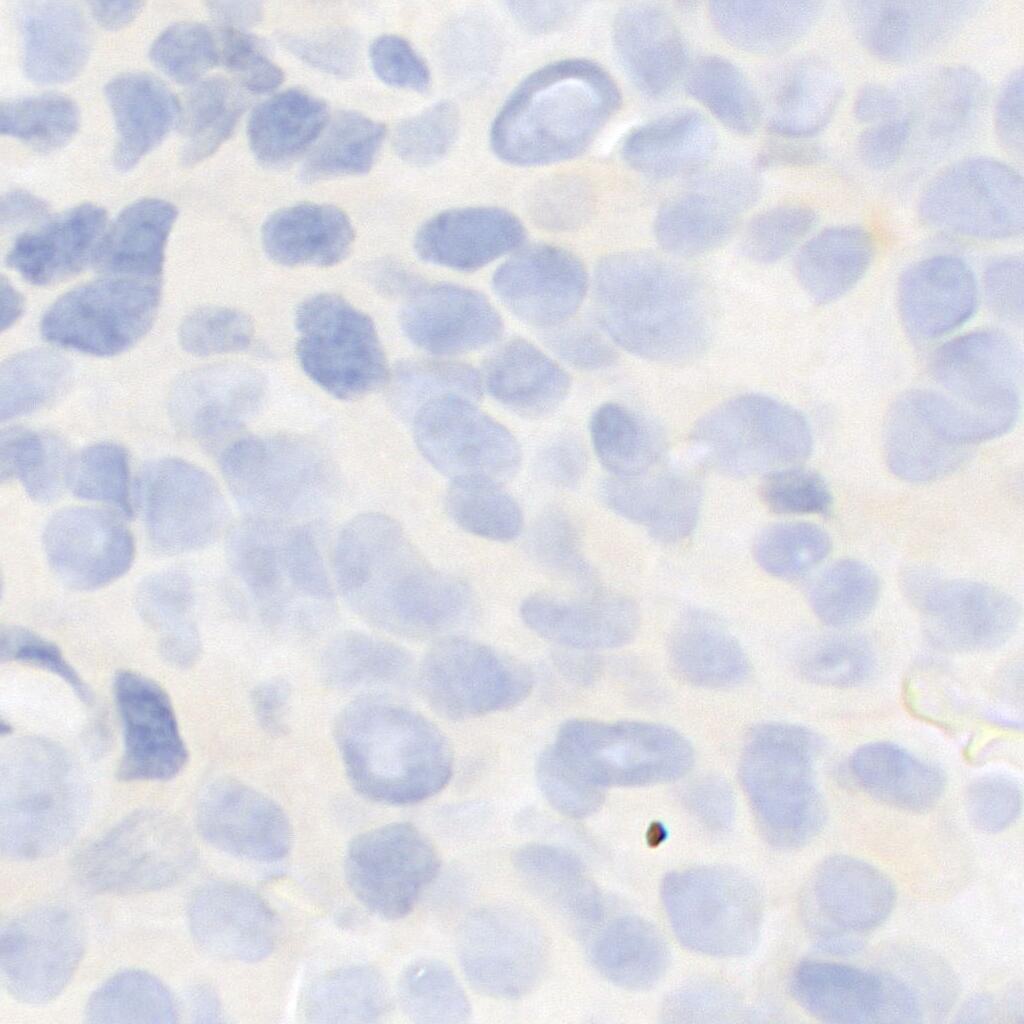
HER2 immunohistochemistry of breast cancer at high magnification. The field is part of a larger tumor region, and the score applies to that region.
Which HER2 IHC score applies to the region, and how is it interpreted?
HER2 score of the region: 0 (negative). One field does not decide a patient's score, which is read over all tumor cells in the specimen.